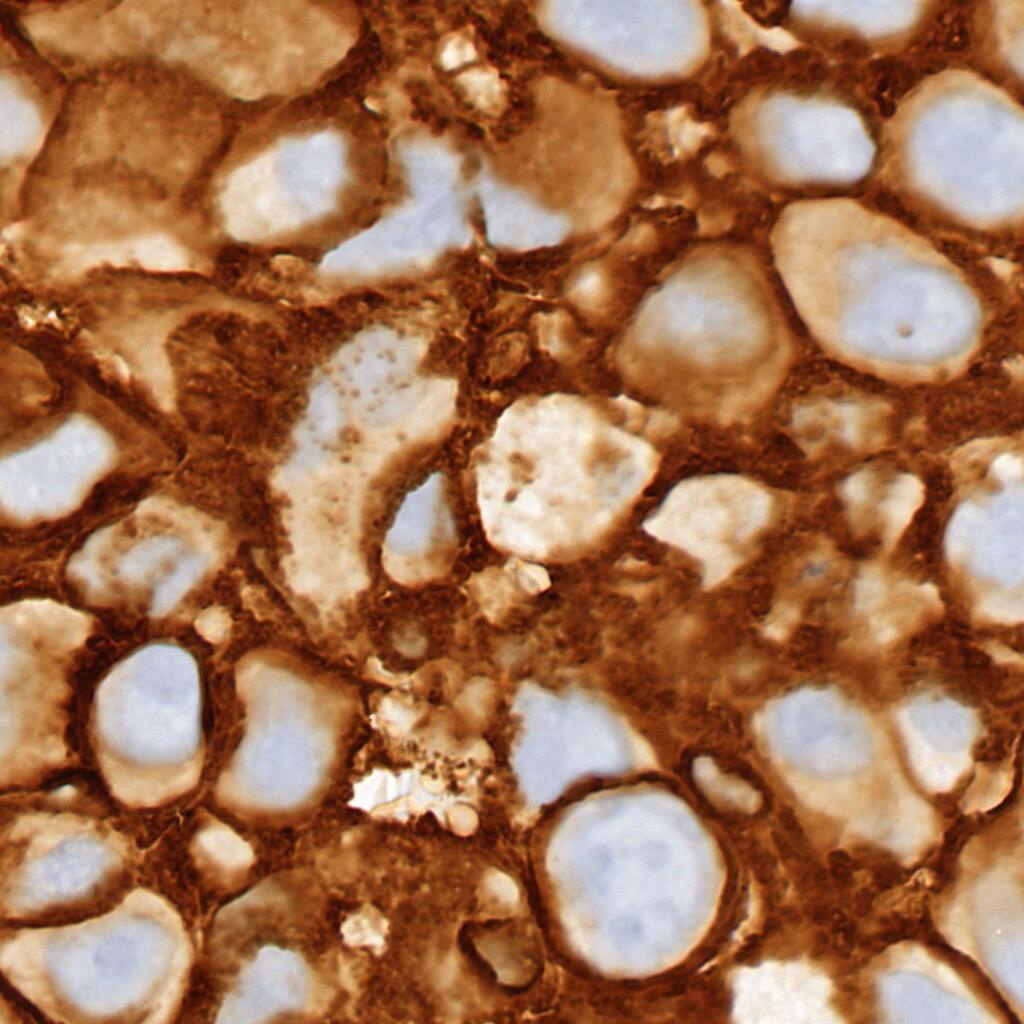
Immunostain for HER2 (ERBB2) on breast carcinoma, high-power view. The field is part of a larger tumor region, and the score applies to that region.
HER2 score of the region: 3+
Interpretation: positive